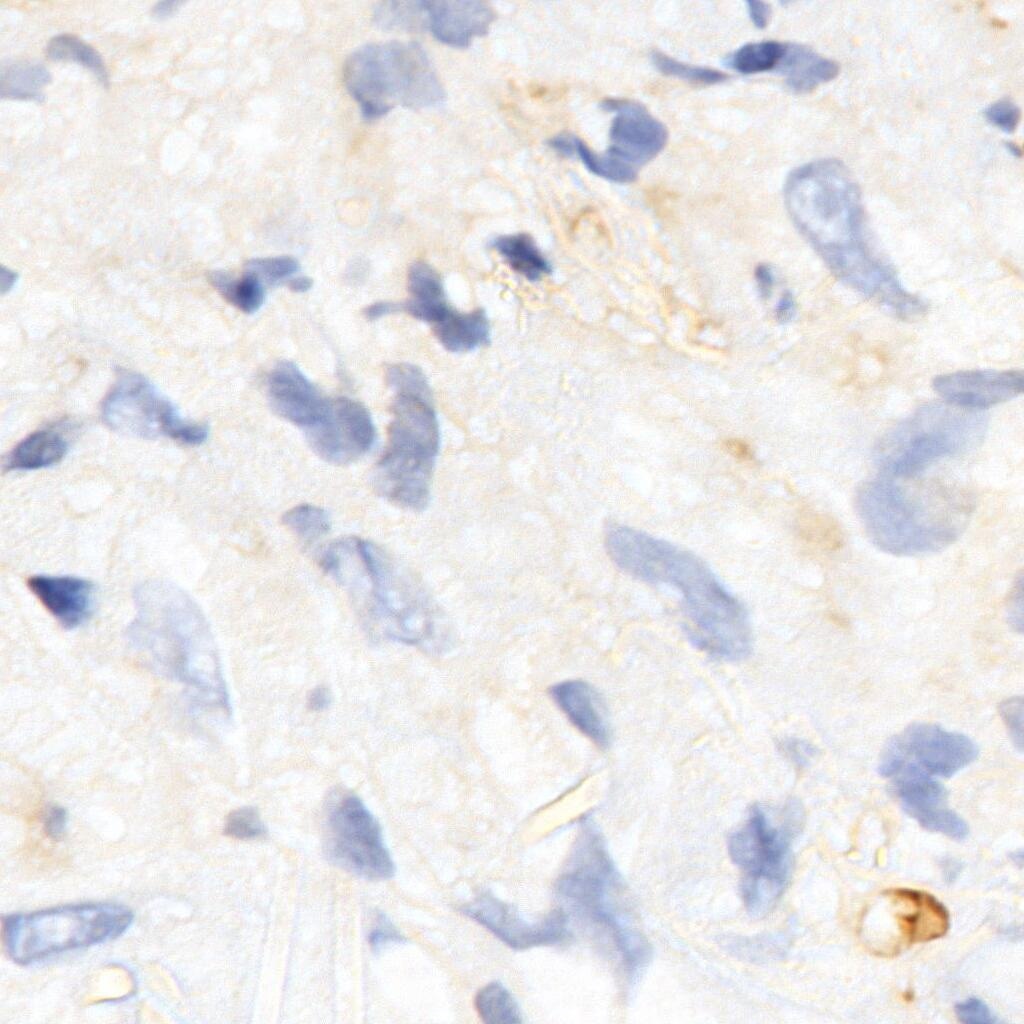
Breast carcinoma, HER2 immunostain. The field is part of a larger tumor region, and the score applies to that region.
IHC score of the tumor region: 0
Interpretation: negative